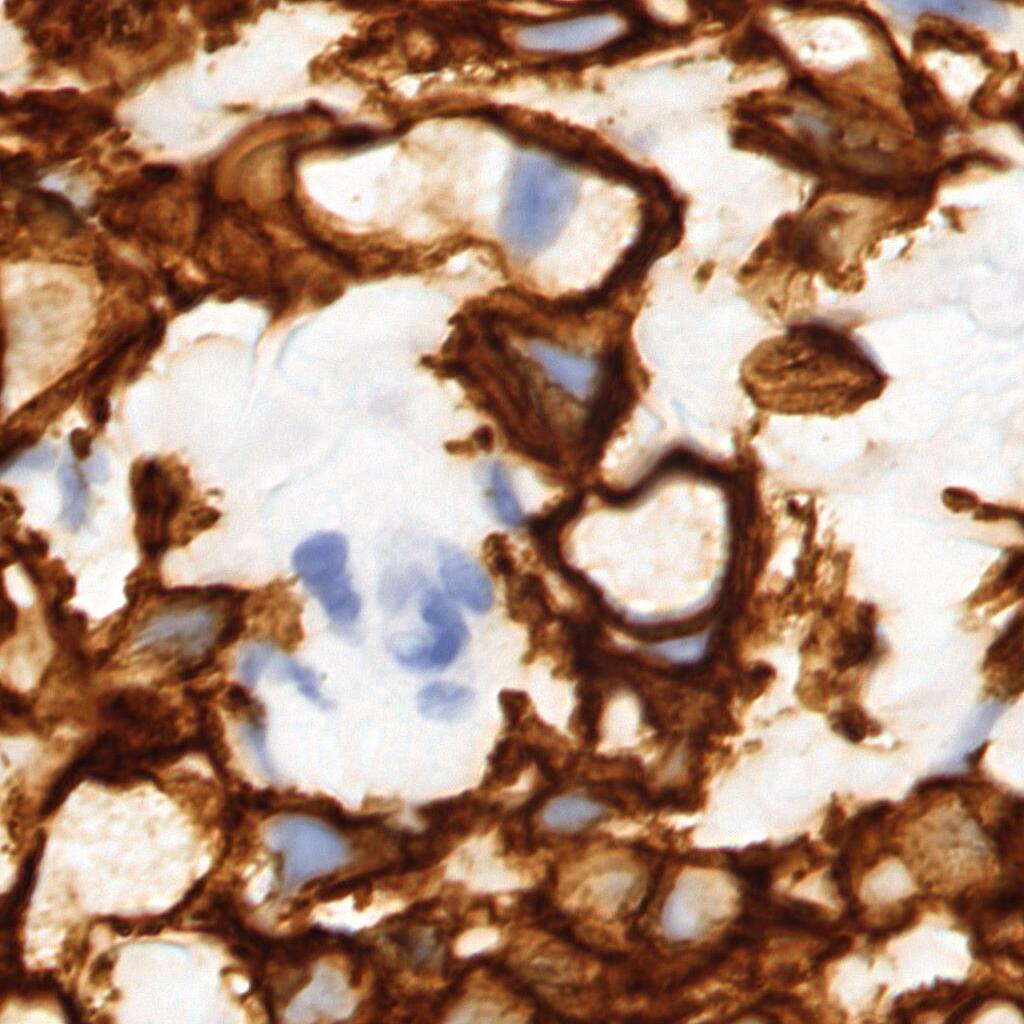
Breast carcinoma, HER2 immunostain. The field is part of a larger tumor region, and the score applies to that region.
HER2 score of the region: 3+
Interpretation: positive